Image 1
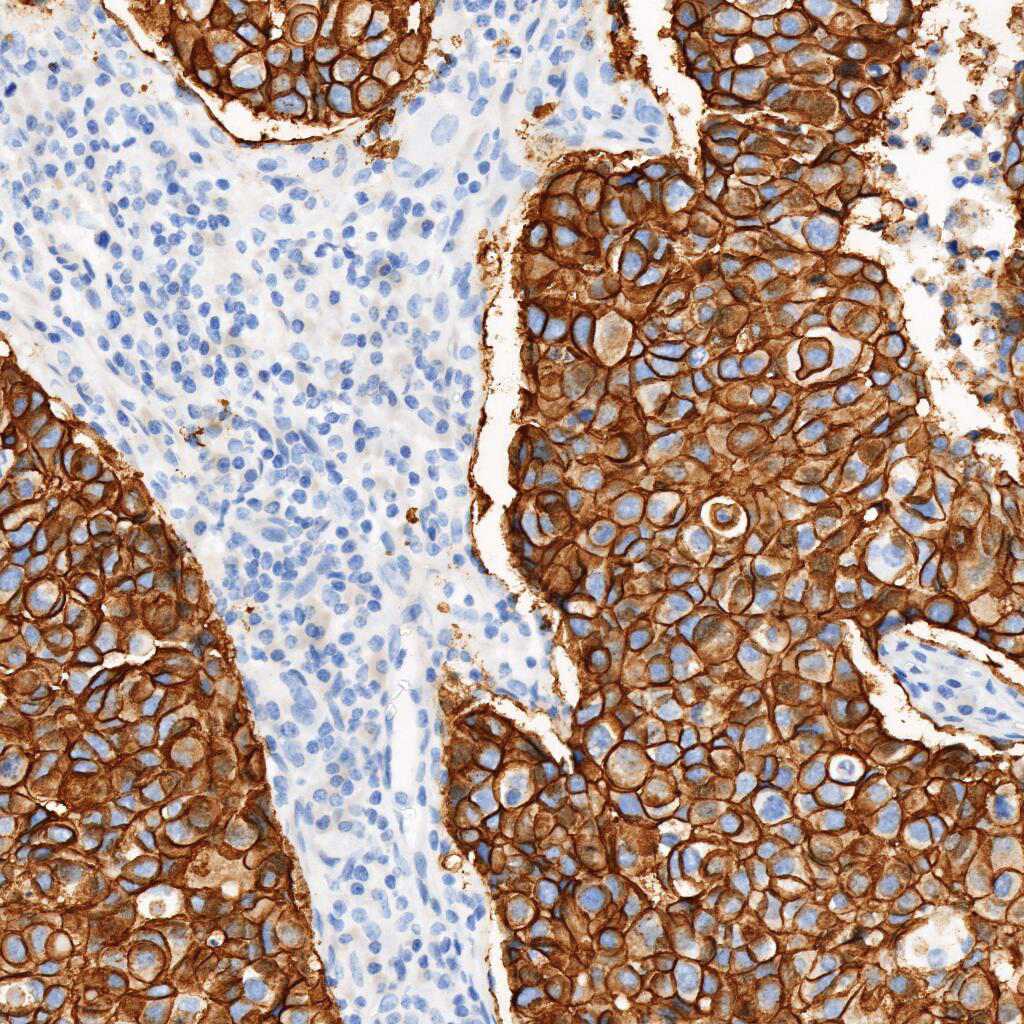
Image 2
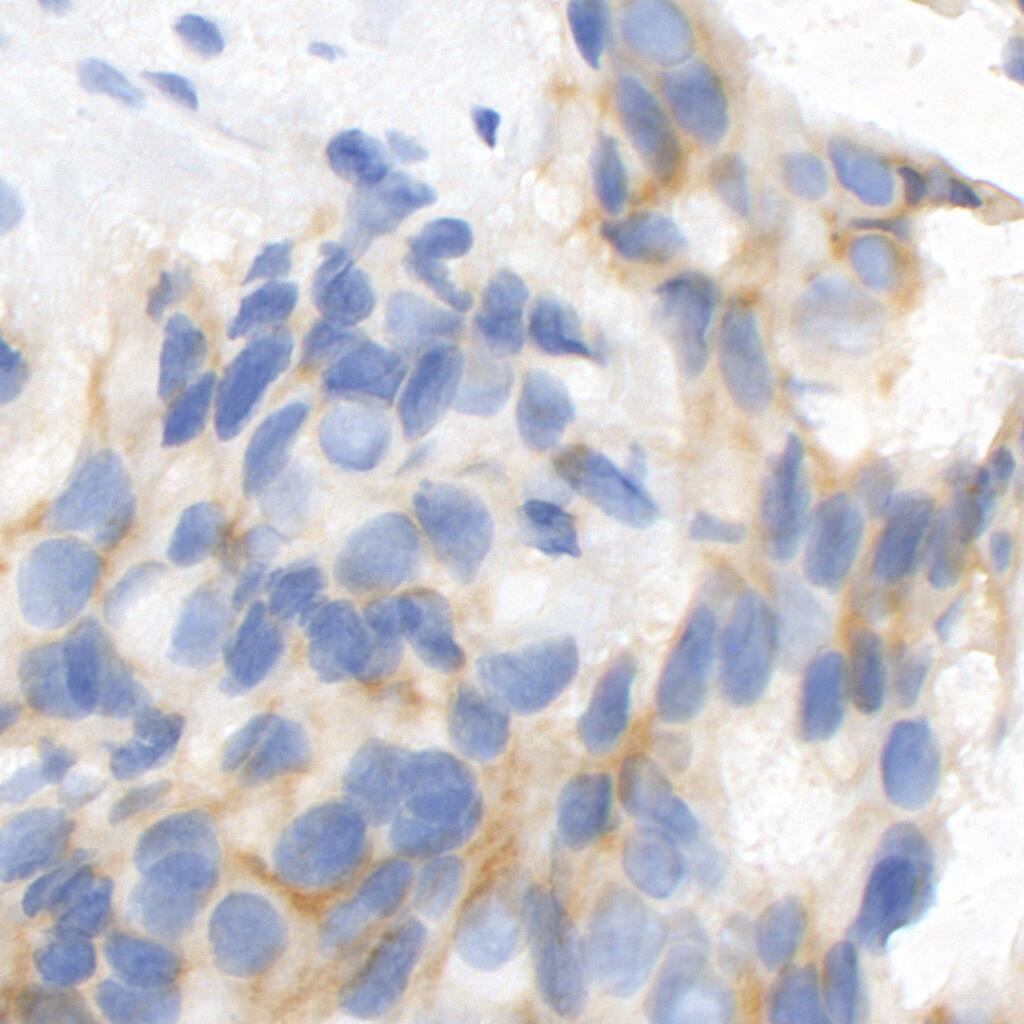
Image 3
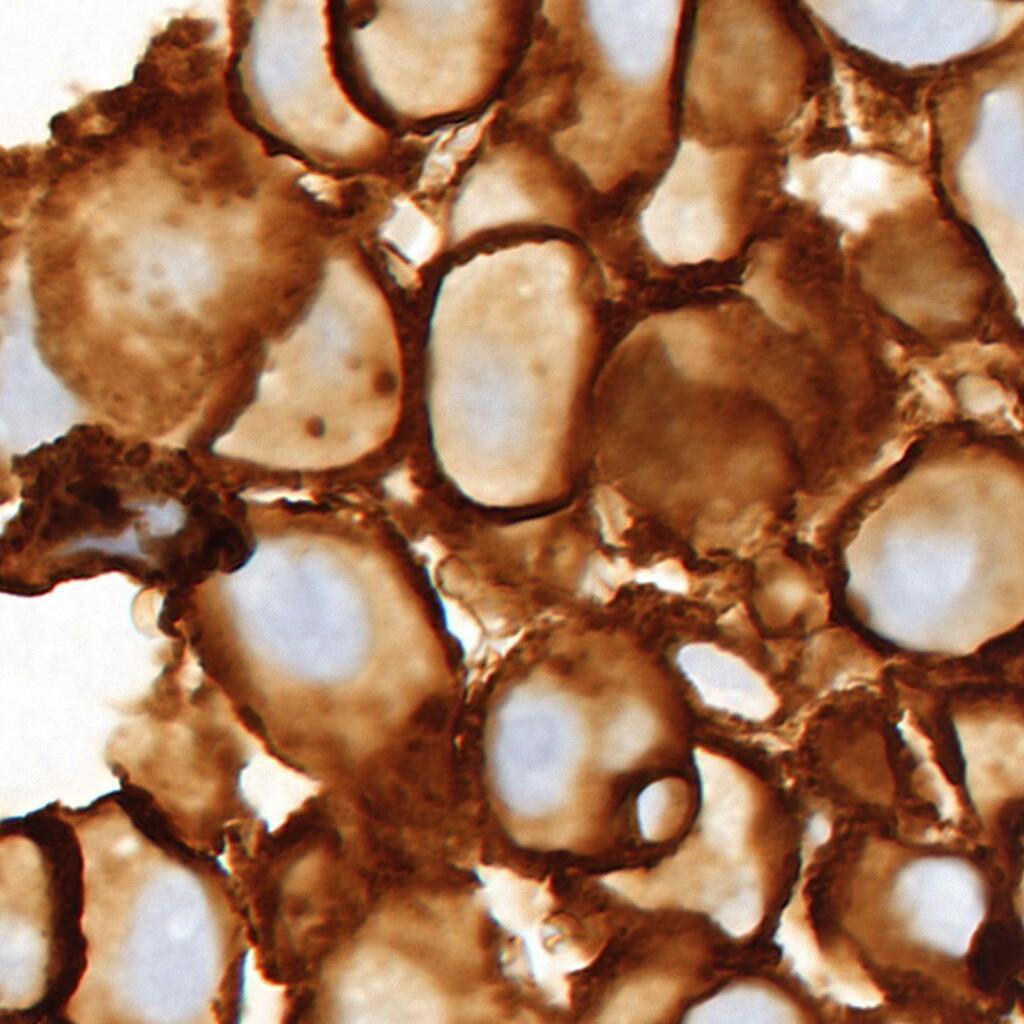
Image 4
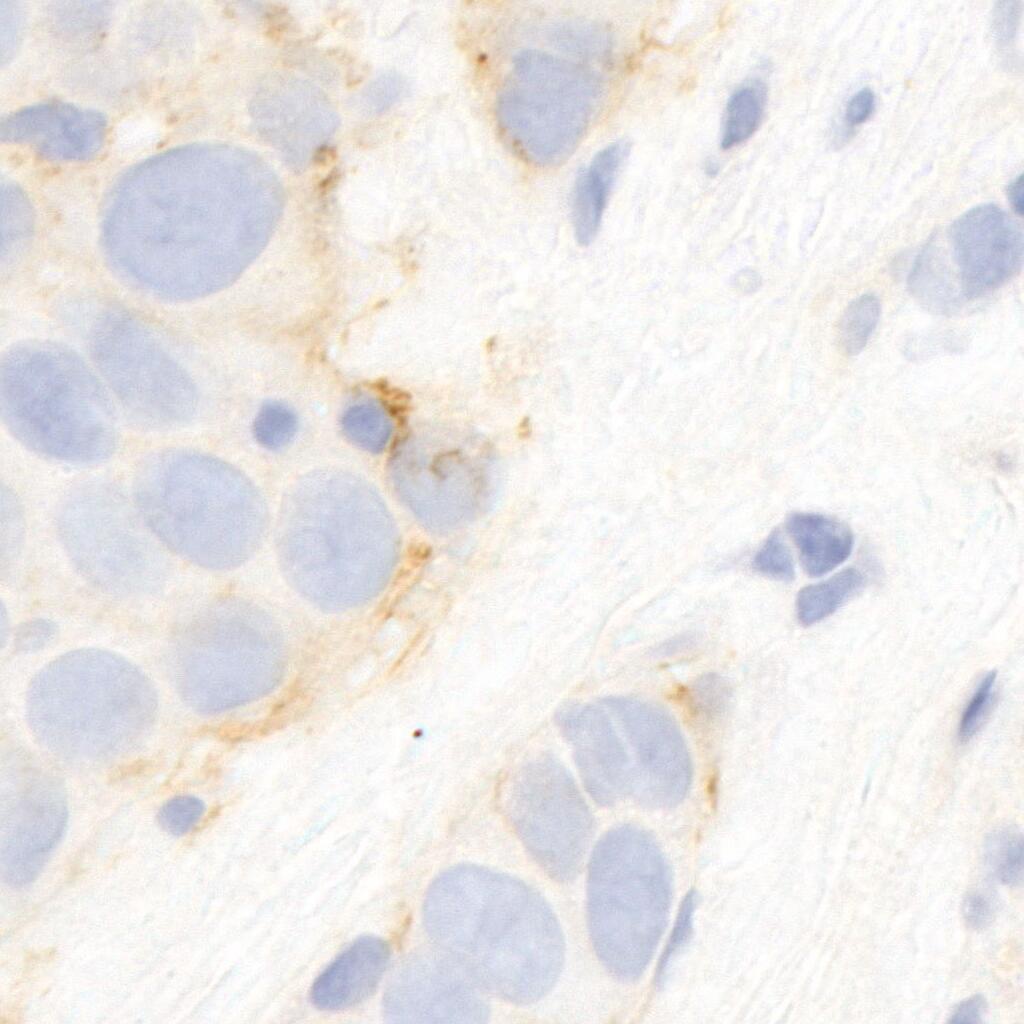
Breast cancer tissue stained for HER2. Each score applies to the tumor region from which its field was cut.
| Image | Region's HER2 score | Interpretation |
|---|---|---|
| 1 | 3+ | positive |
| 2 | 1+ | negative |
| 3 | 3+ | positive |
| 4 | 1+ | negative |